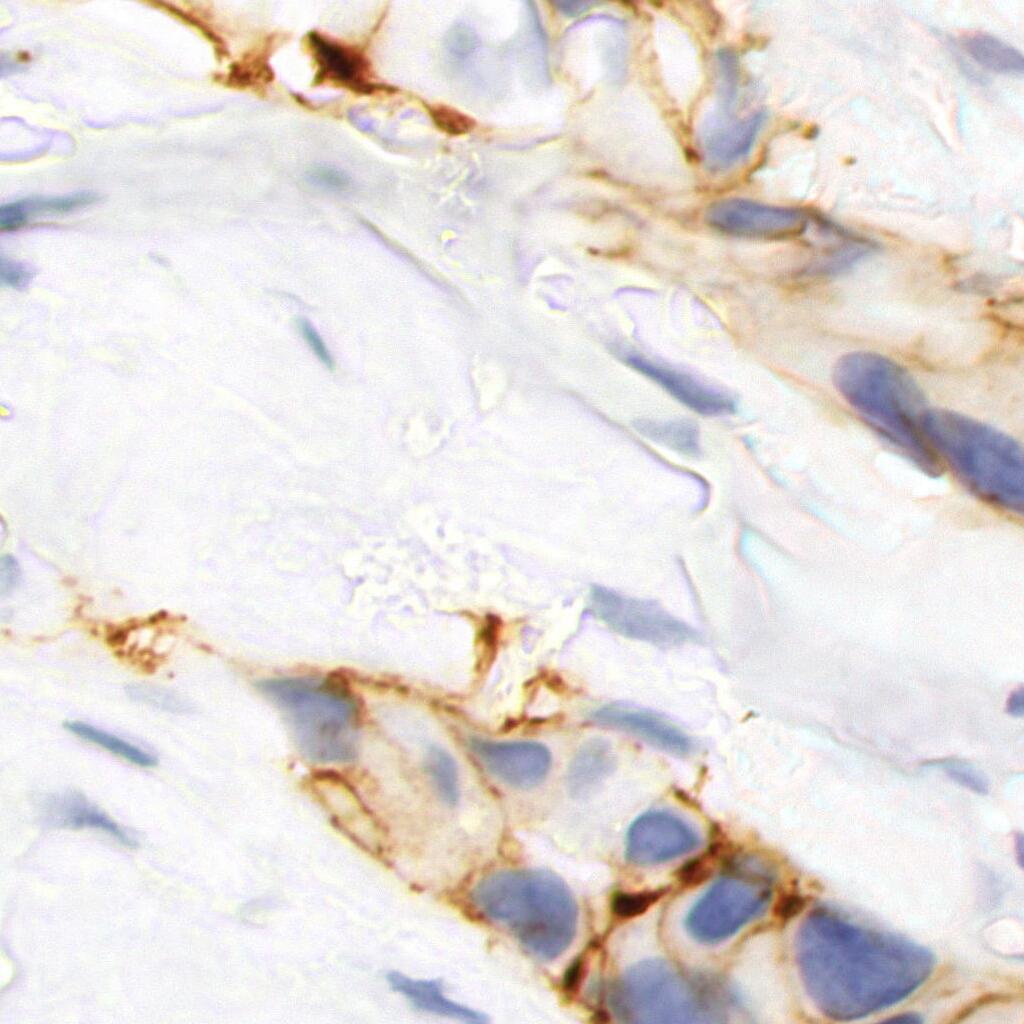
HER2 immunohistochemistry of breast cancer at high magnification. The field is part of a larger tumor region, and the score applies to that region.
The region scores 1+, which is negative. A patient's HER2 score is read over the whole tumor, not one field.